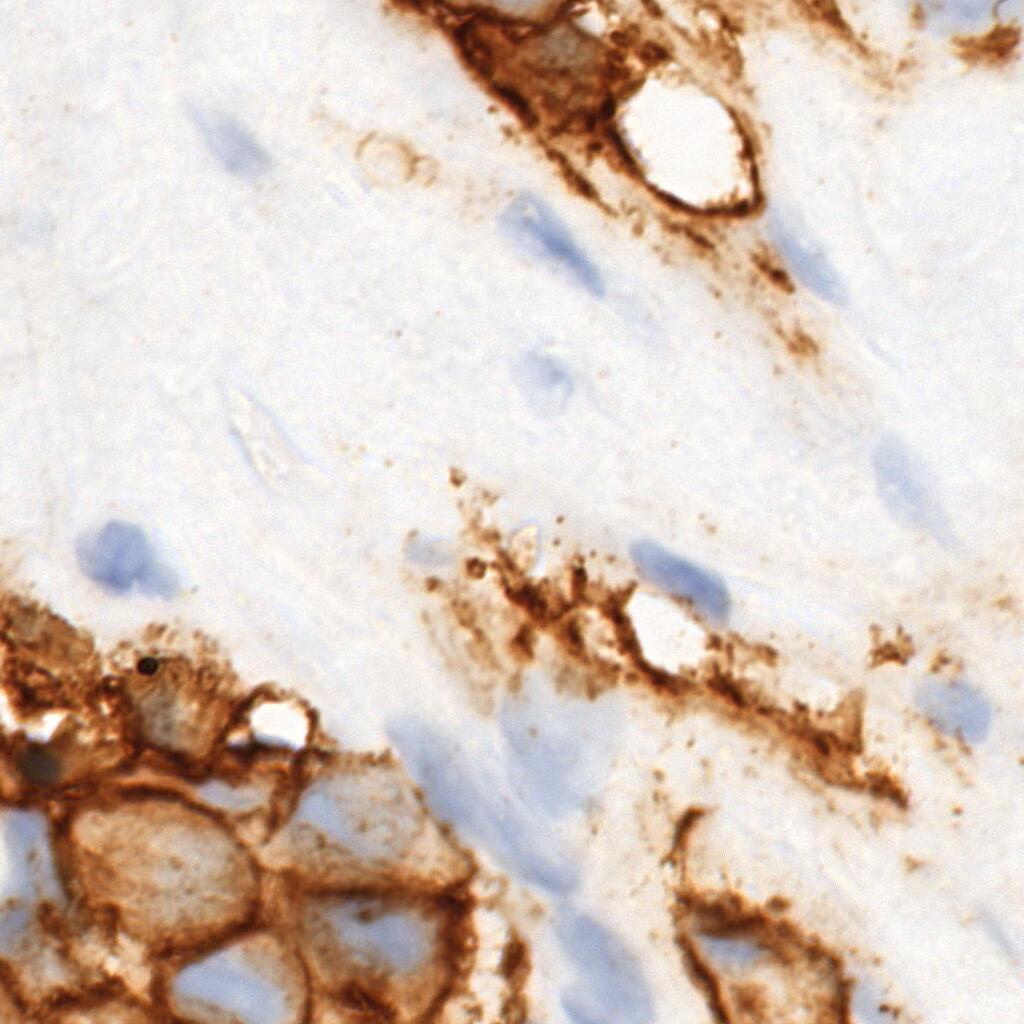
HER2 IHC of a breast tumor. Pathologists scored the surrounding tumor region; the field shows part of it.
IHC score of the tumor region: 3+
Interpretation: positive